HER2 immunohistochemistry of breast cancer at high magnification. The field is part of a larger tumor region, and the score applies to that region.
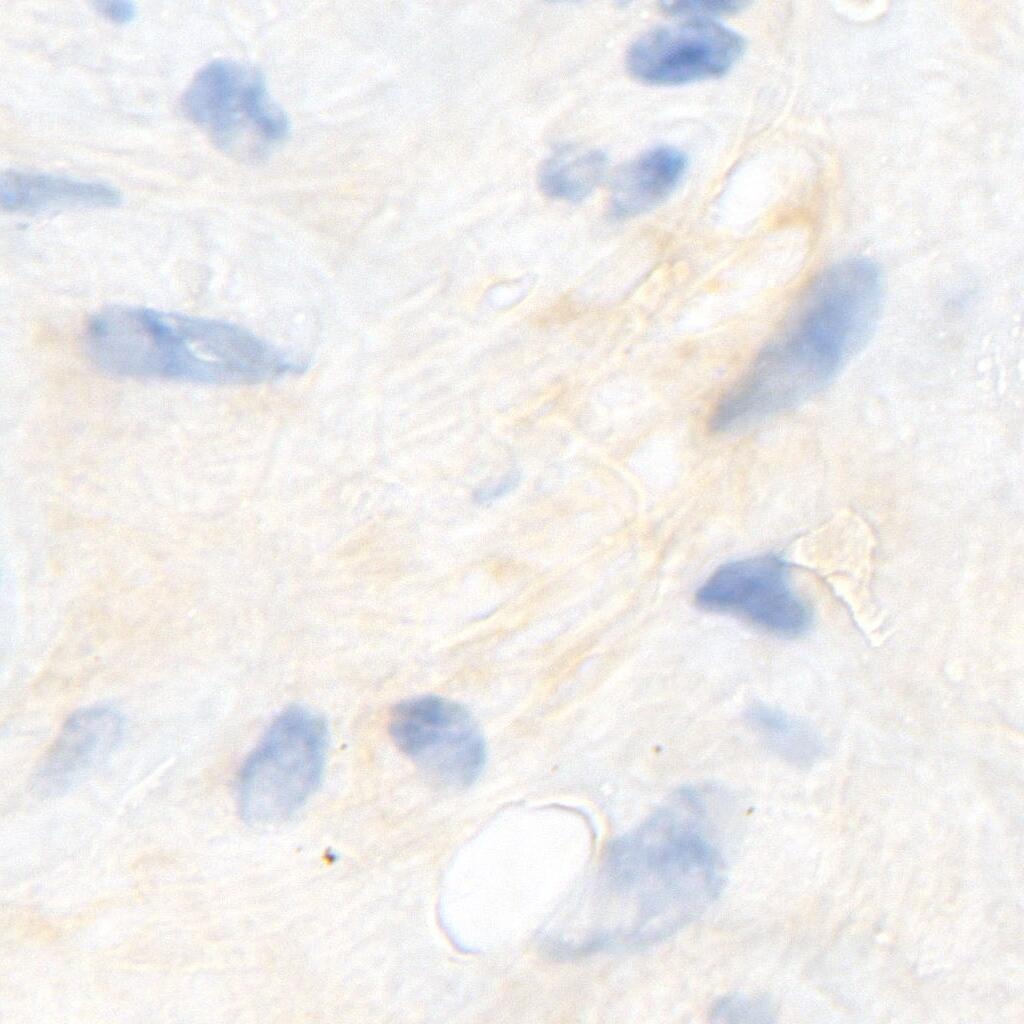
HER2 score of the region: 0
Interpretation: negative